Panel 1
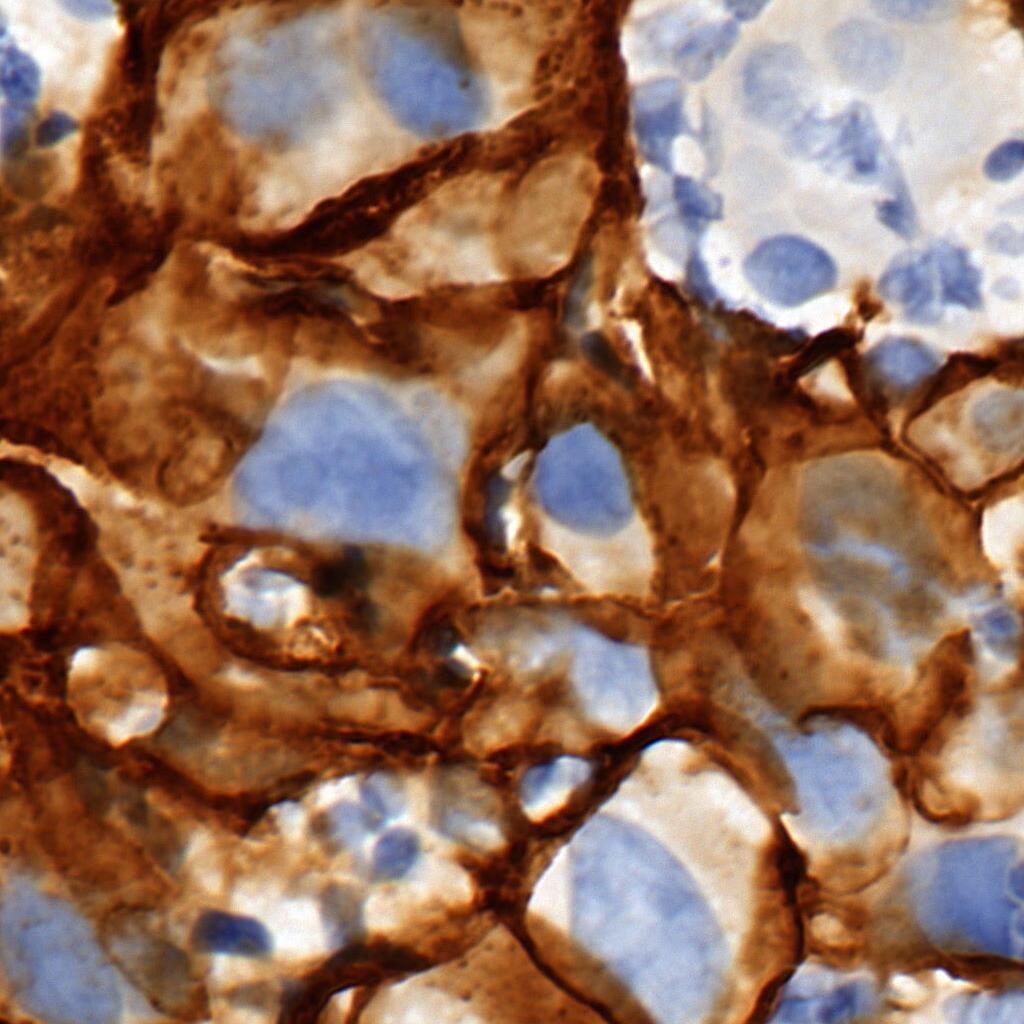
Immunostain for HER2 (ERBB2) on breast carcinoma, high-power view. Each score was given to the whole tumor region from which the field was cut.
{"region_her2_score": "3+", "interpretation": "positive"}
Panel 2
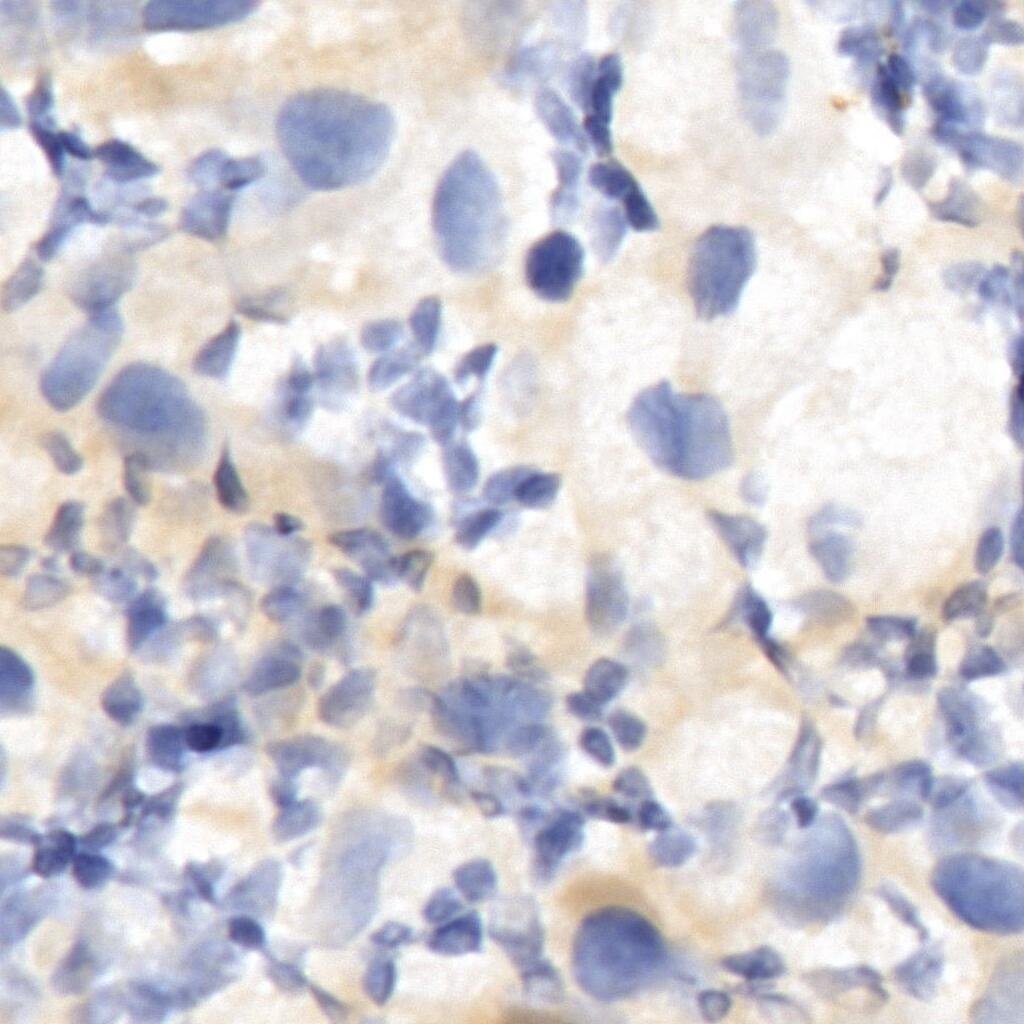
{"region_her2_score": "0", "interpretation": "negative"}